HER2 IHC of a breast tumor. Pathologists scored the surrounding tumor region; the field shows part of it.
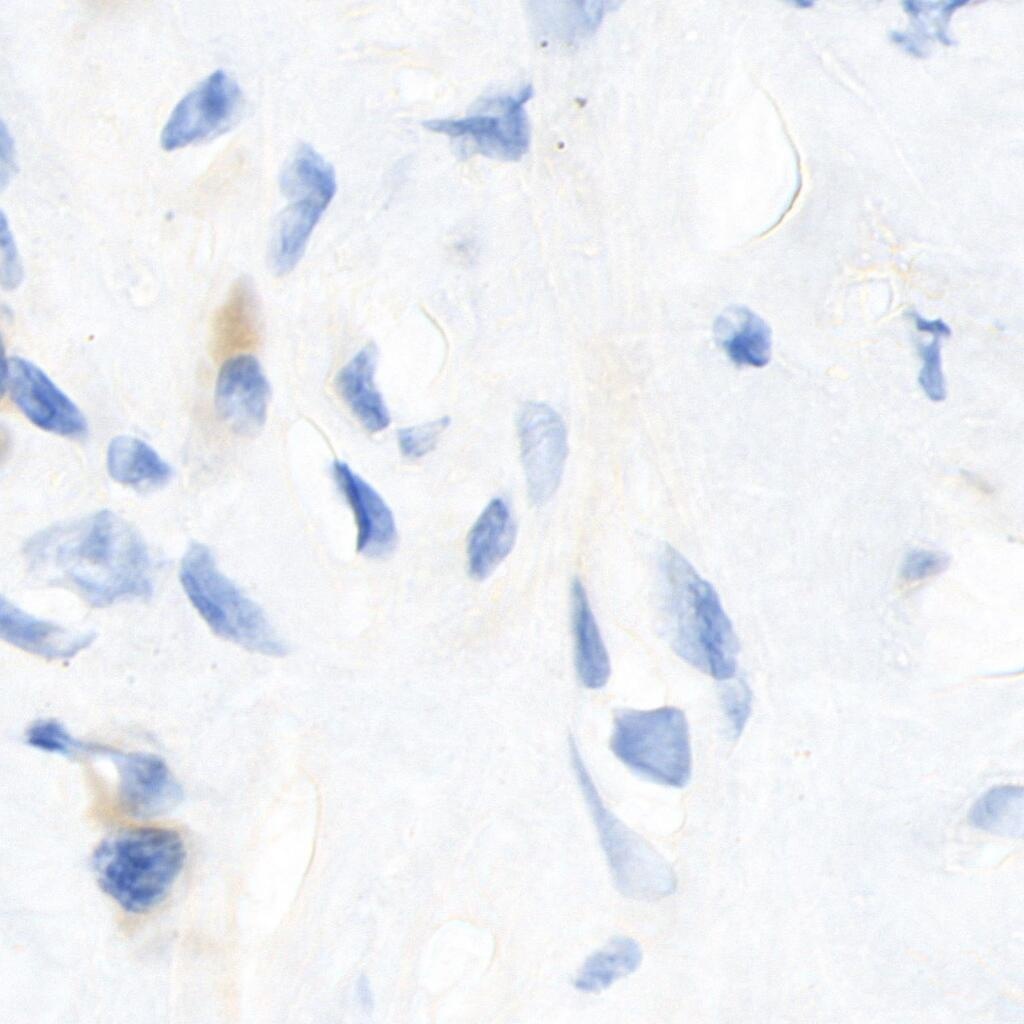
IHC score of the tumor region: 0
Interpretation: negative